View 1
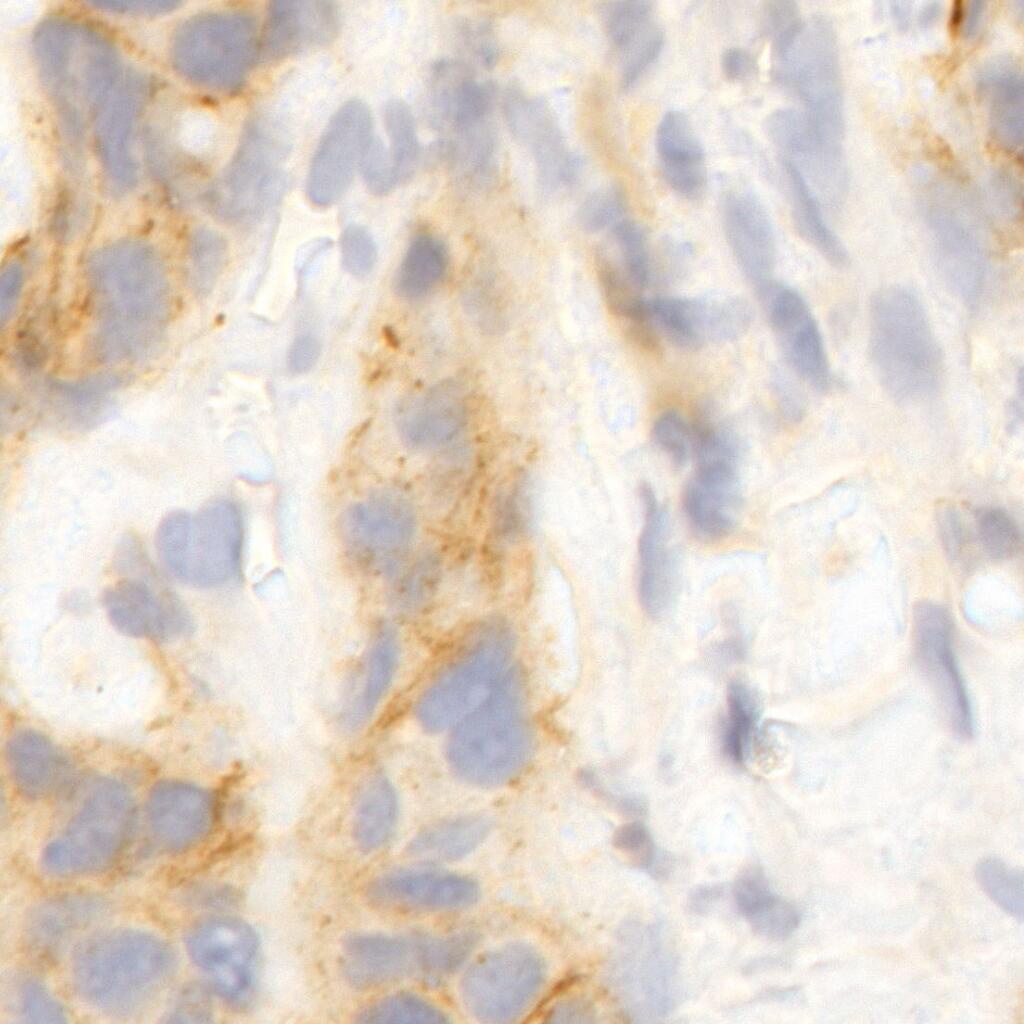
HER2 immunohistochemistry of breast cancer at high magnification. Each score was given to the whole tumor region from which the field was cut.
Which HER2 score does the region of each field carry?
The region is negative for HER2 by immunohistochemistry (score 1+).
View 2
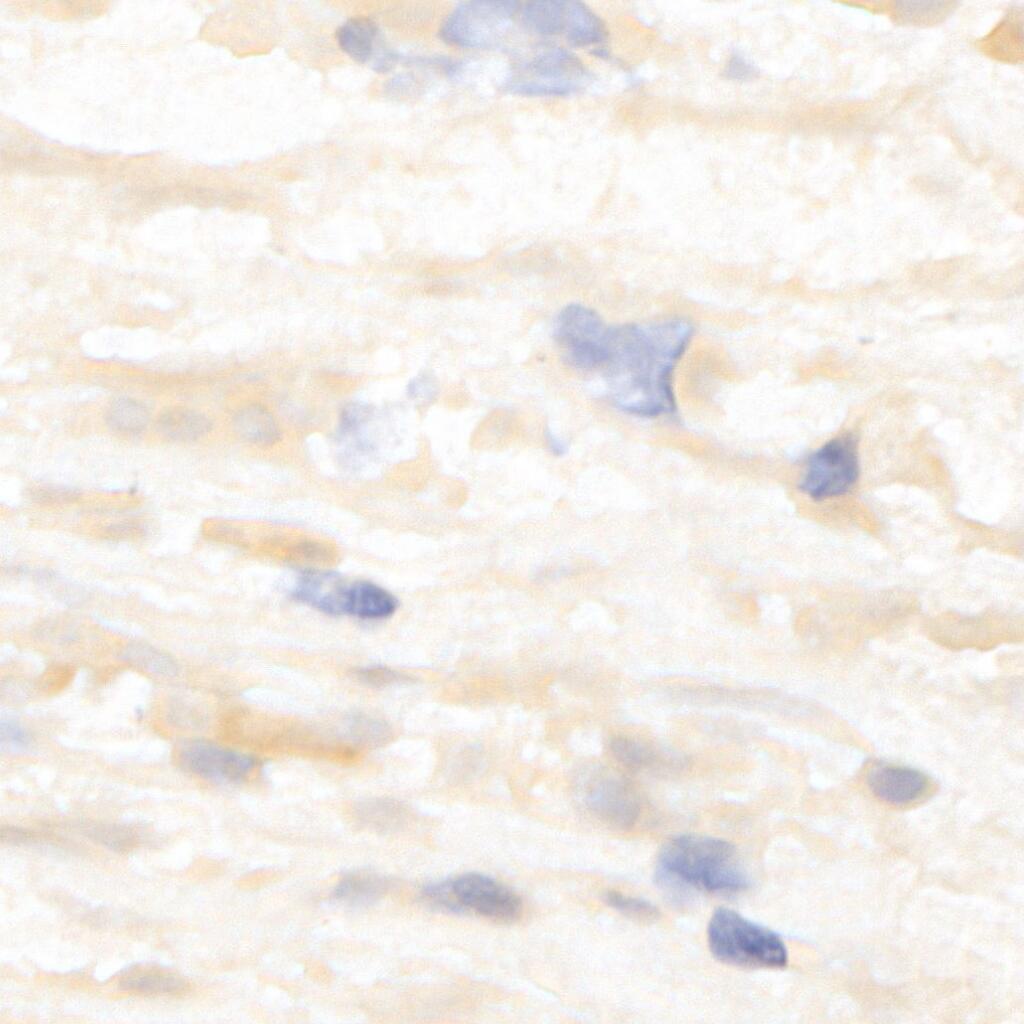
The region scores 0, which is negative.
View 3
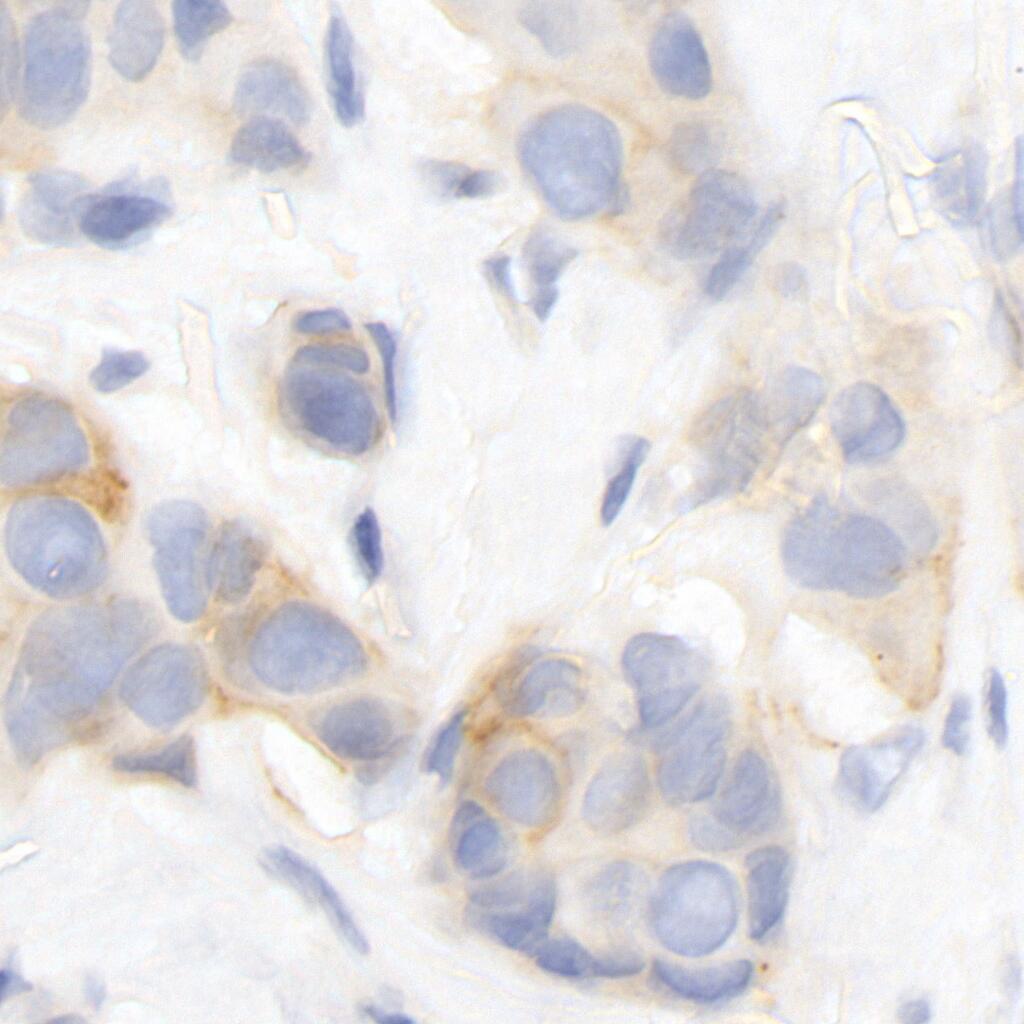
The region is negative for HER2 by immunohistochemistry (score 1+).
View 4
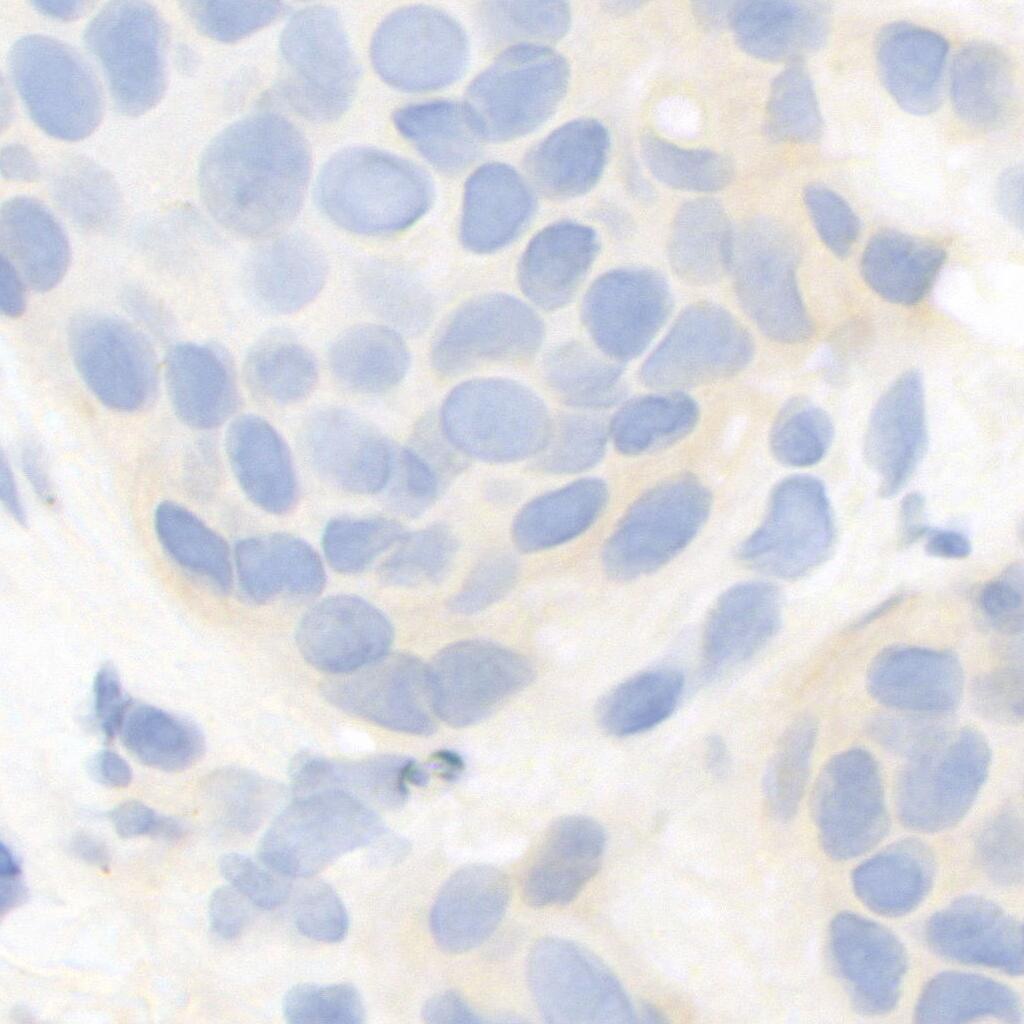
The region is negative for HER2 by immunohistochemistry (score 0).